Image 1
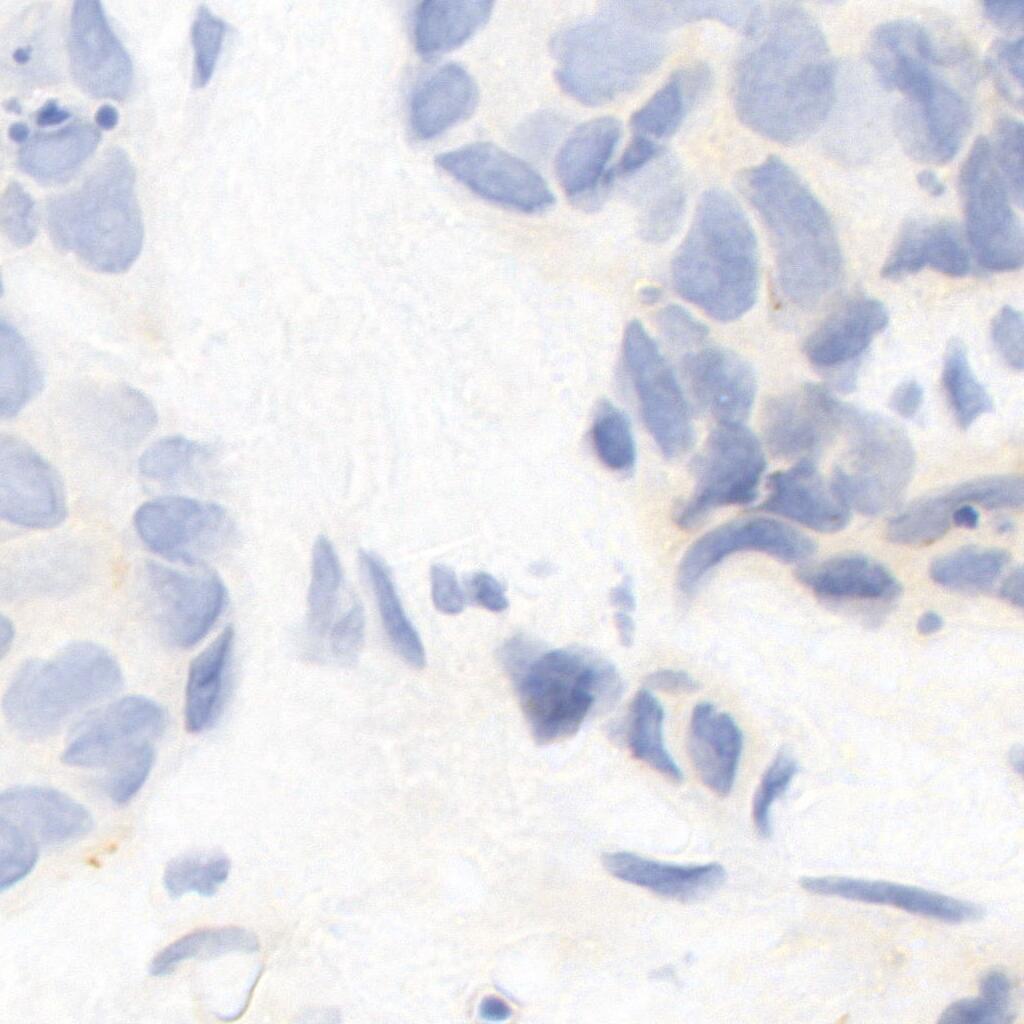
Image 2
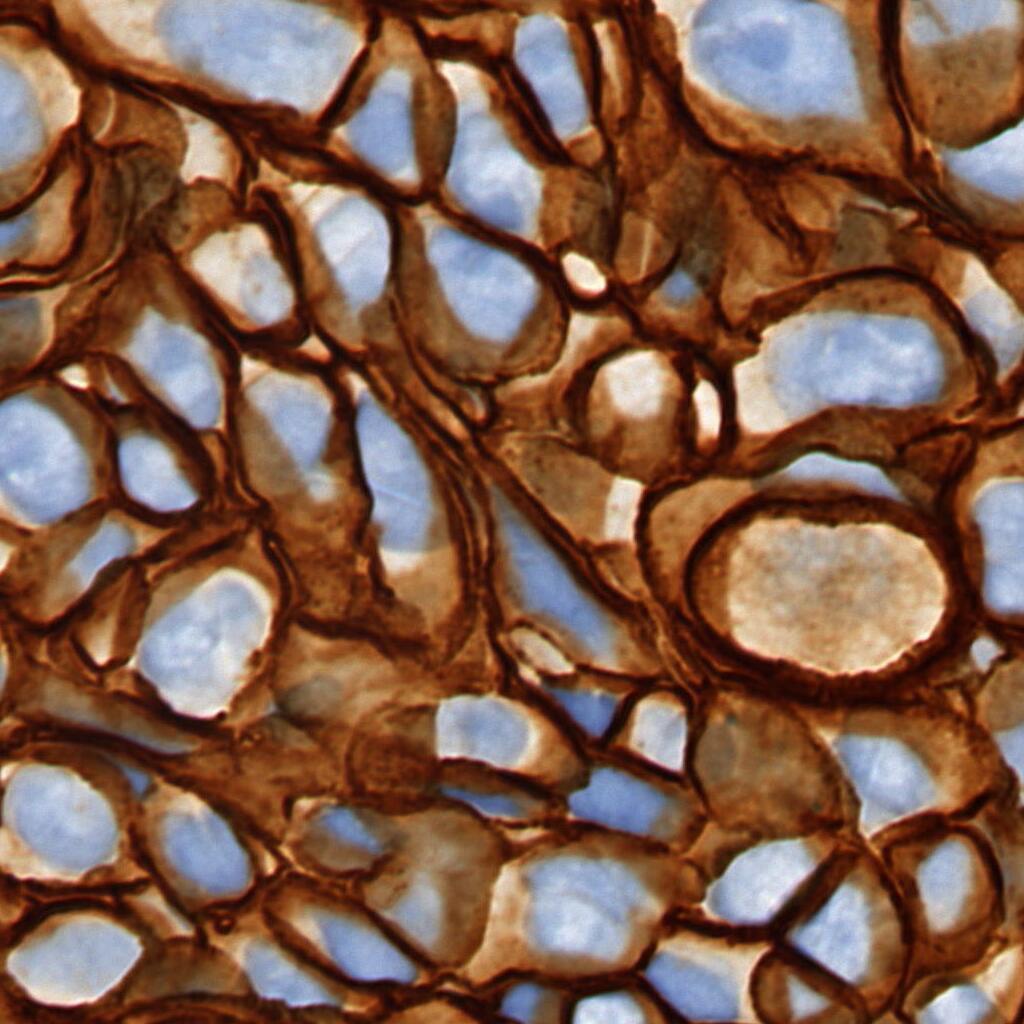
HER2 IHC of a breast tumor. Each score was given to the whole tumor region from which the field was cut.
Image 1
The region is negative for HER2 by immunohistochemistry (score 0).
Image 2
Region's HER2 IHC score: 3+, positive. This score means intense, complete circumferential membrane staining in over 10% of tumor cells.